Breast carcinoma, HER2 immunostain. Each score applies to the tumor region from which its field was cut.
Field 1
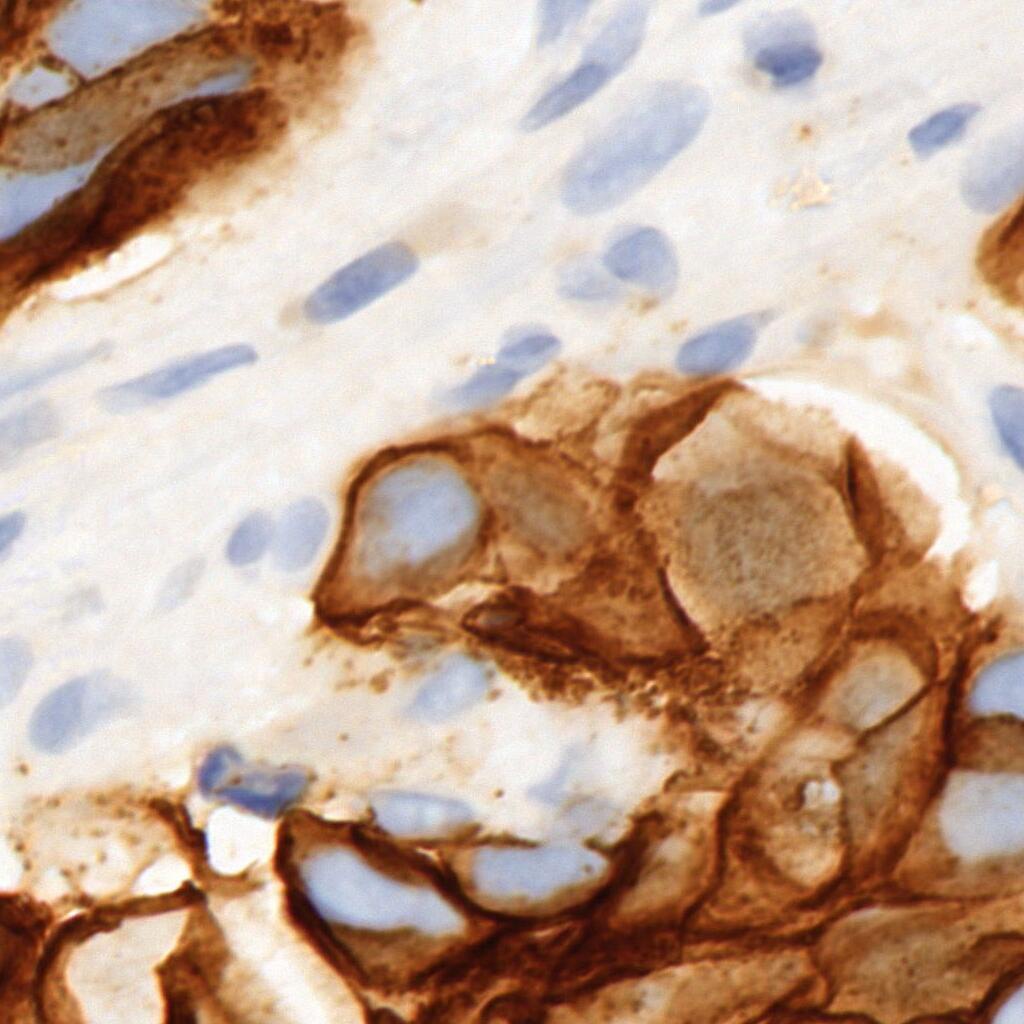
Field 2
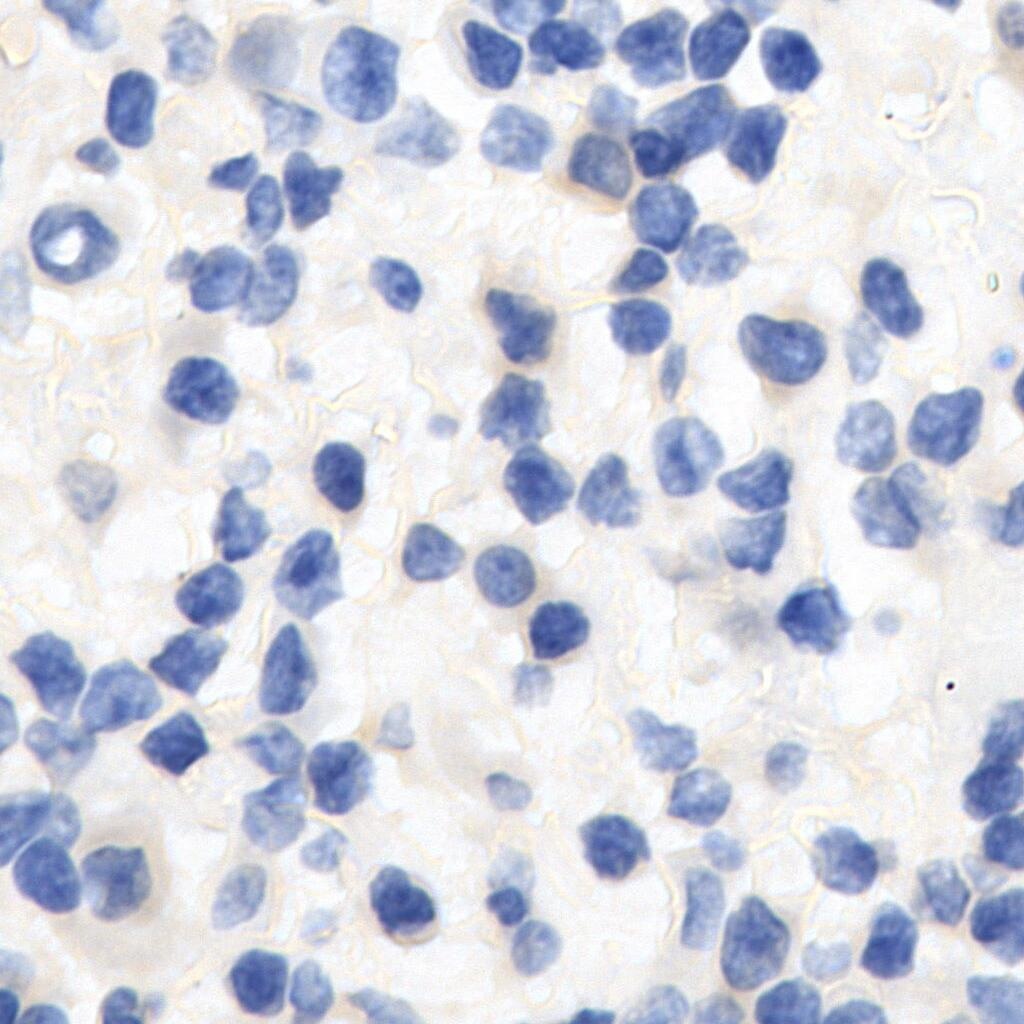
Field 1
{"region_her2_score": "3+", "interpretation": "positive"}
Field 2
{"region_her2_score": "0", "interpretation": "negative"}